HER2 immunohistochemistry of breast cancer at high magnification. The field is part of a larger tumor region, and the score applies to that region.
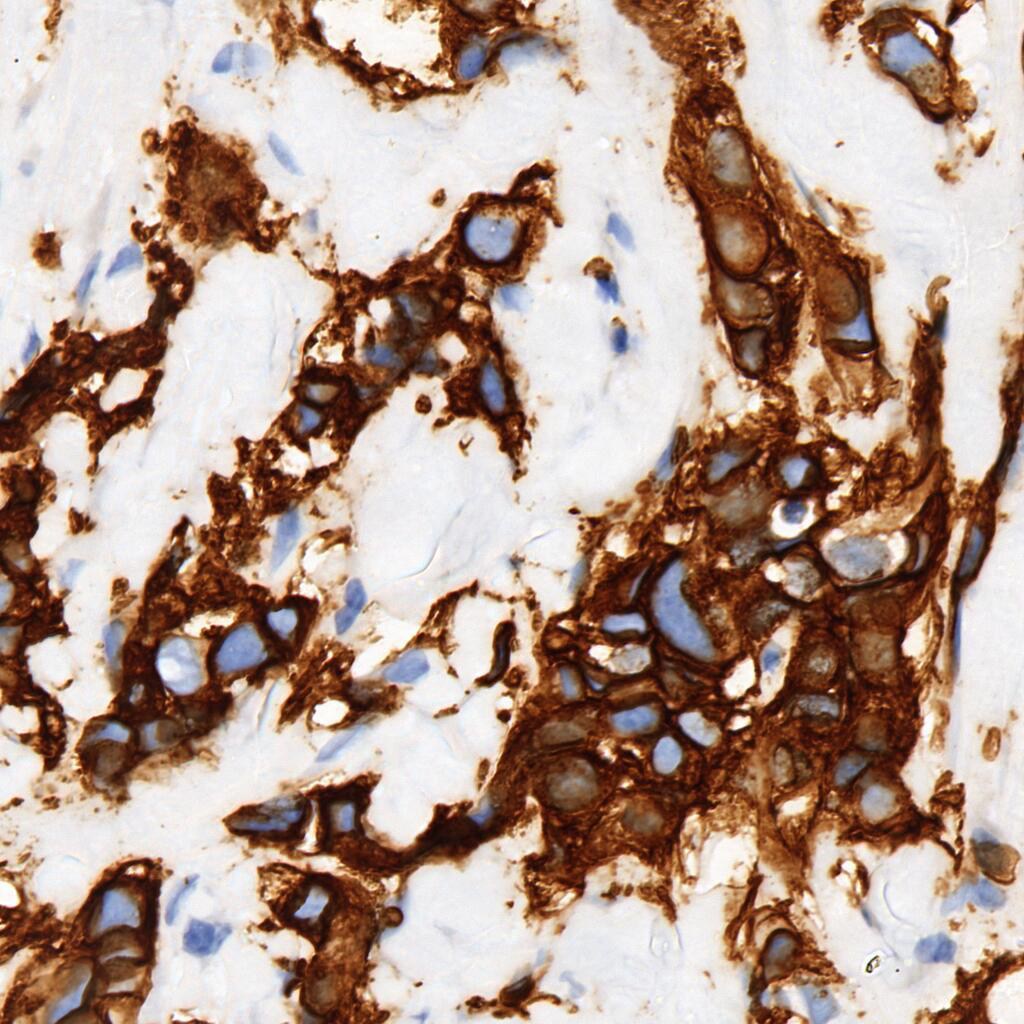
{"region_her2_ihc_score": "3+", "interpretation": "positive"}